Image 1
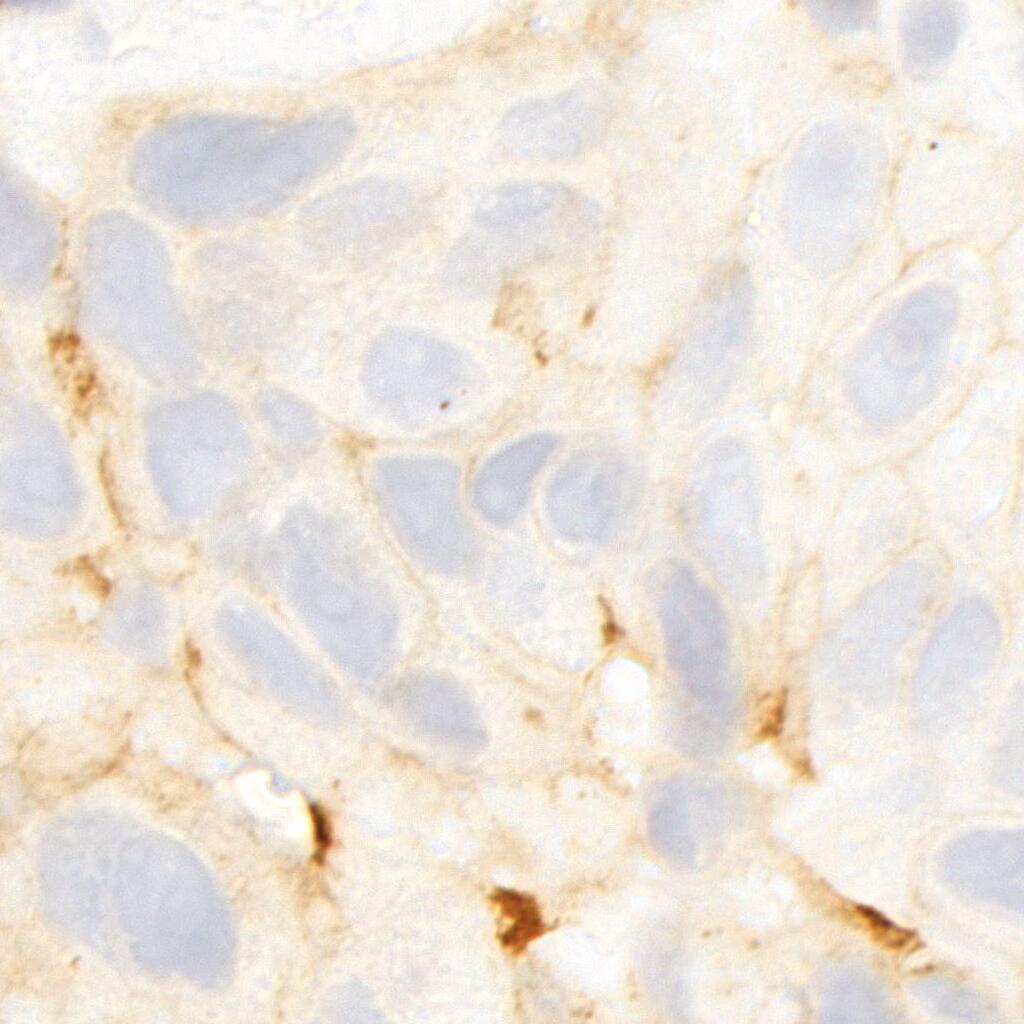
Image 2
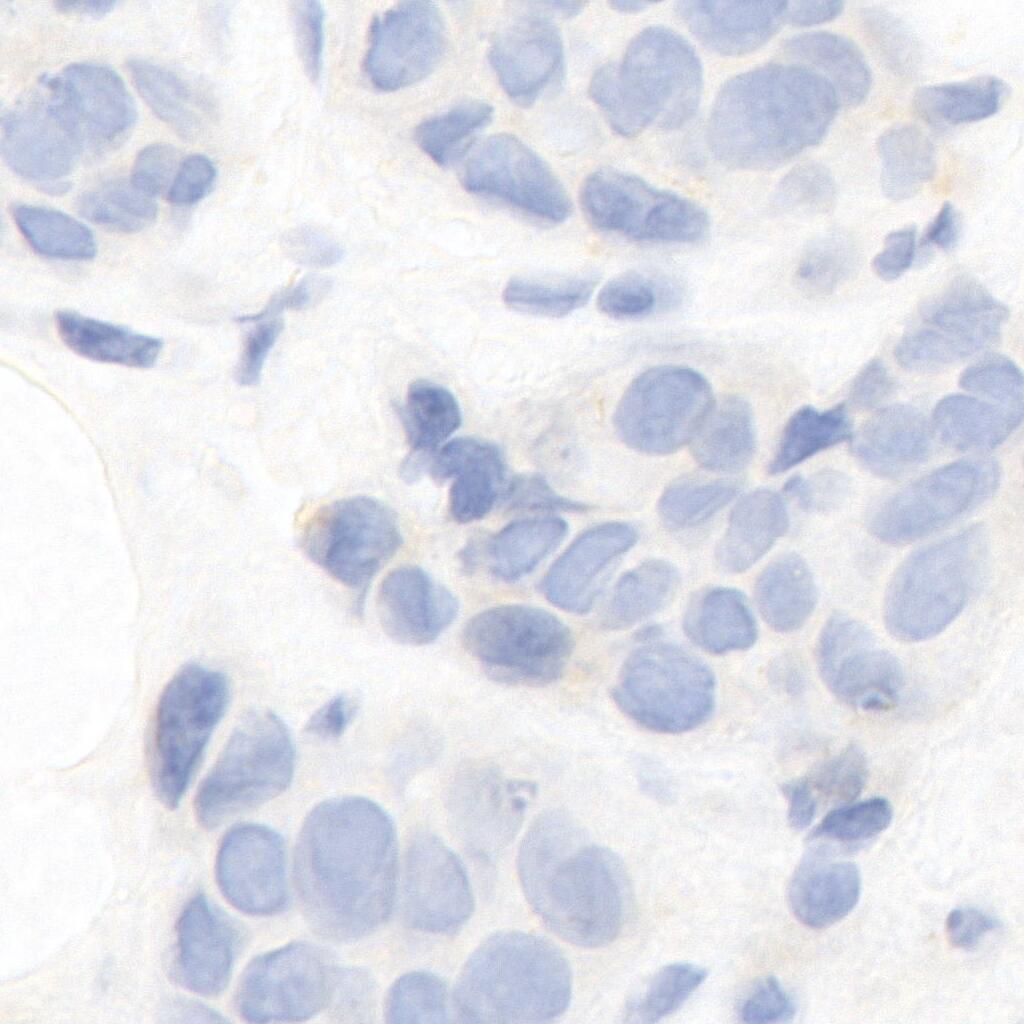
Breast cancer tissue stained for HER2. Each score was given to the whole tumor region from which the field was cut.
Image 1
HER2 score of the region: 1+, negative. This score means faint or weak, incomplete membrane staining. A patient's HER2 score is read over the whole tumor, not one field.
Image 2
The region scores 0, which is negative.